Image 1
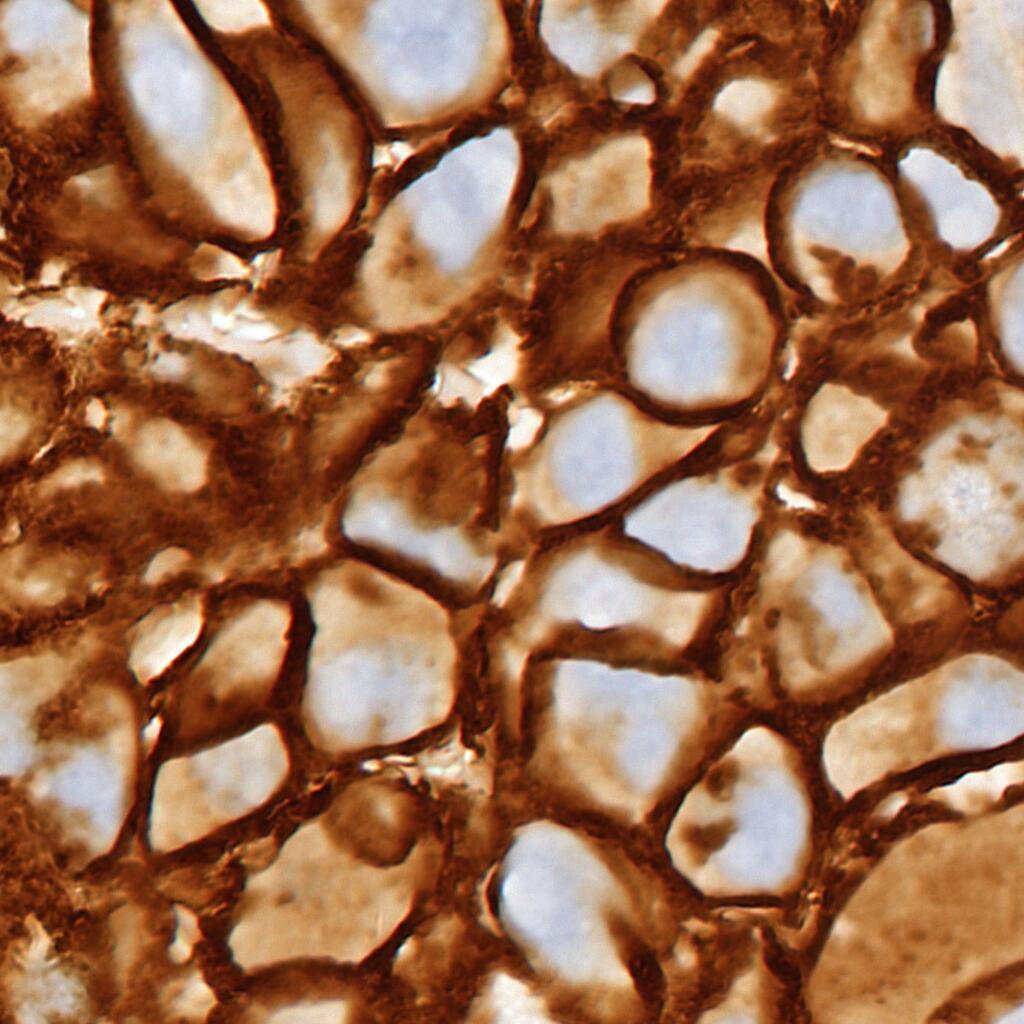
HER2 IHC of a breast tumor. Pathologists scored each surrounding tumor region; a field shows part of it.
IHC score of the tumor region: 3+
Interpretation: positive
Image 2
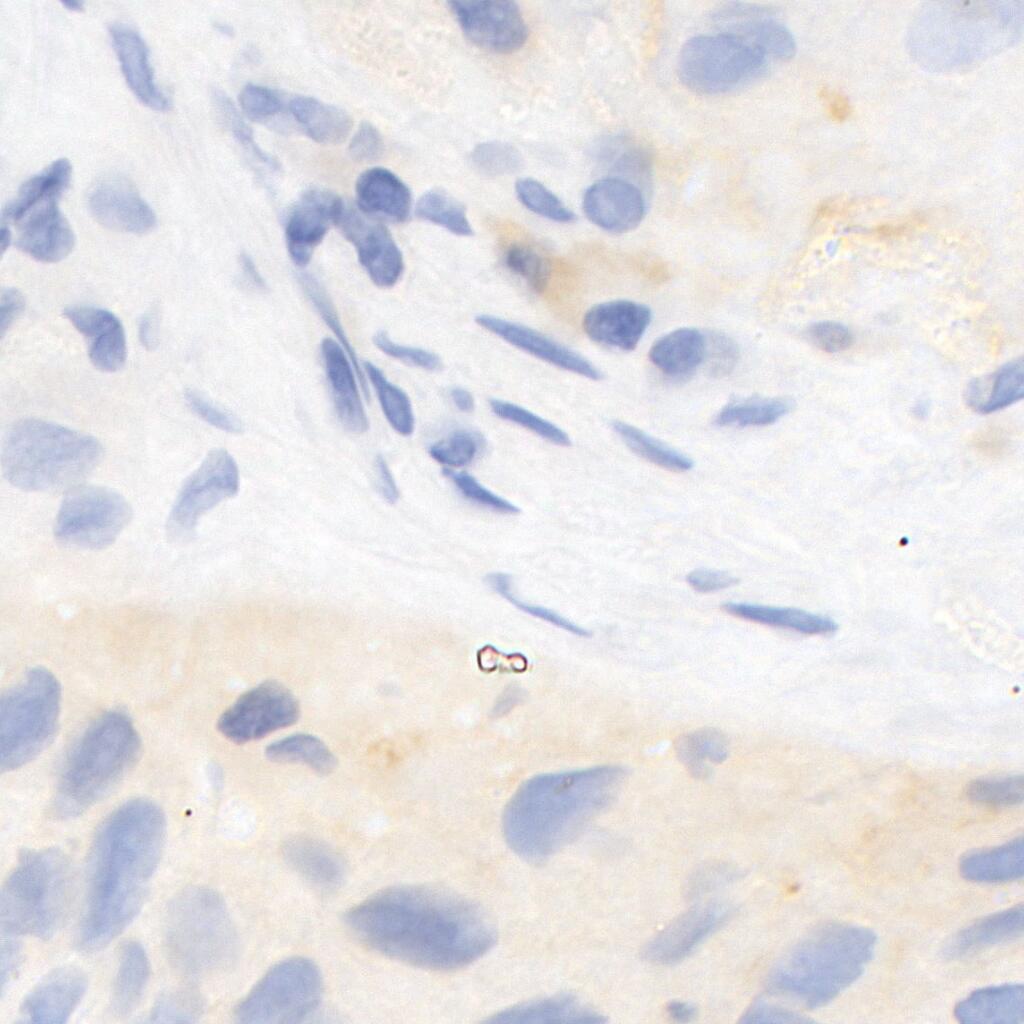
HER2 score of the region: 0
Interpretation: negative